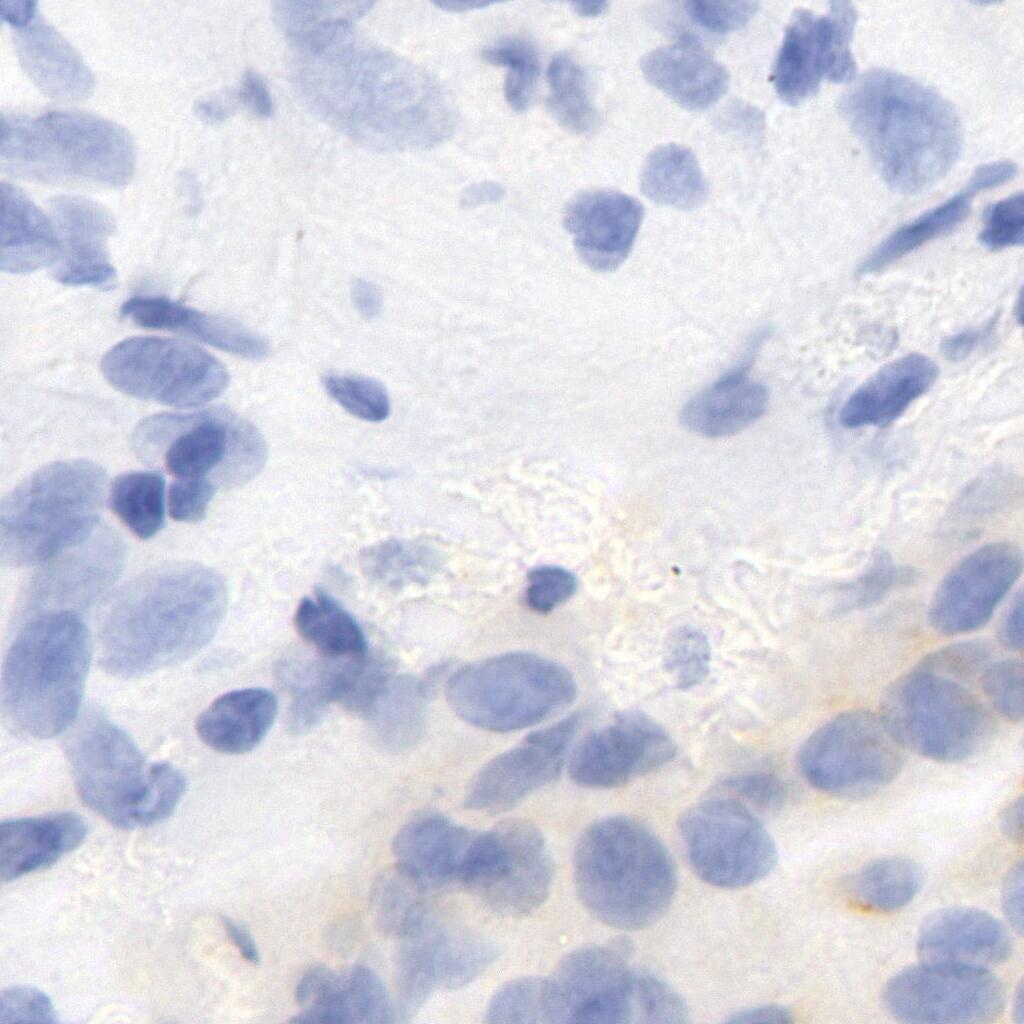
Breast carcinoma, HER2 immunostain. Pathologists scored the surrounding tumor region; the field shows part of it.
HER2 score of the region: 0
Interpretation: negative